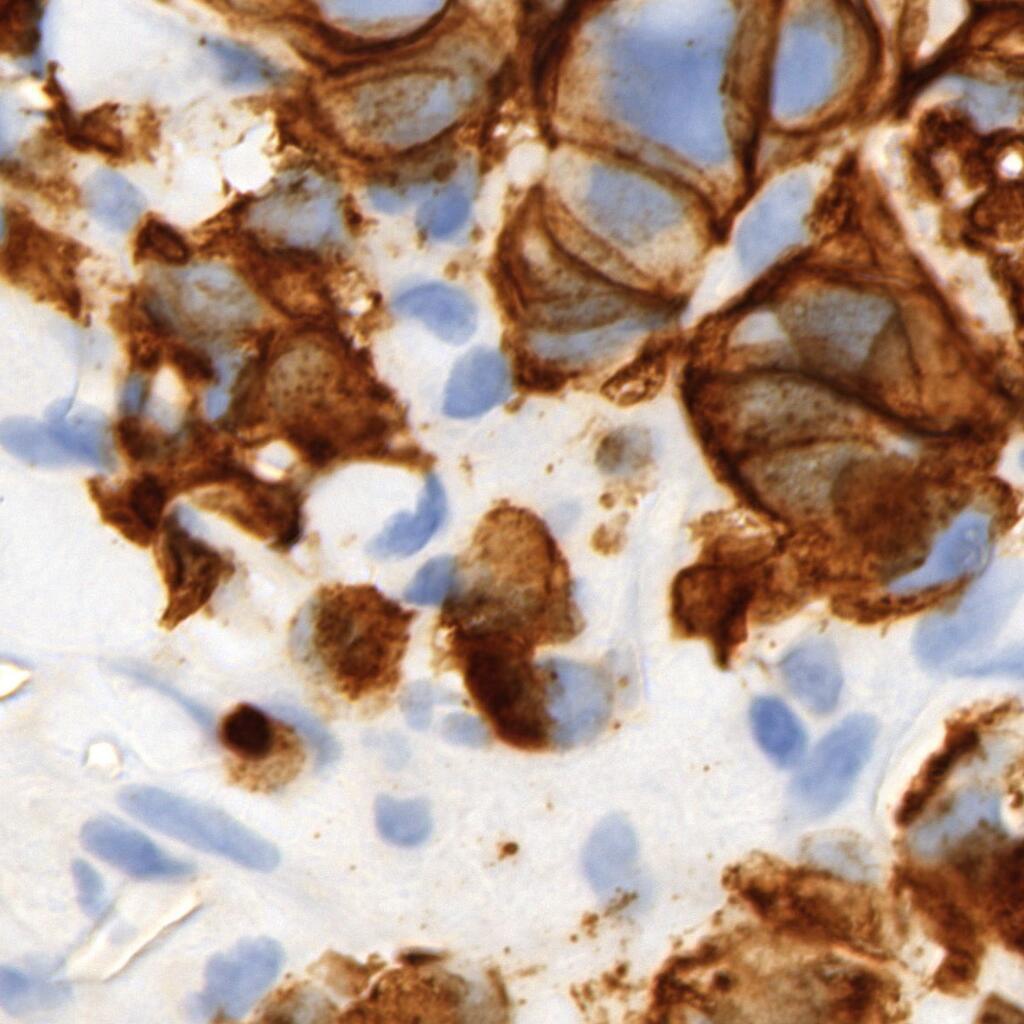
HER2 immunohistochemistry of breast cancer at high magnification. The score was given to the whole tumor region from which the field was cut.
Region's HER2 IHC score: 3+, positive.